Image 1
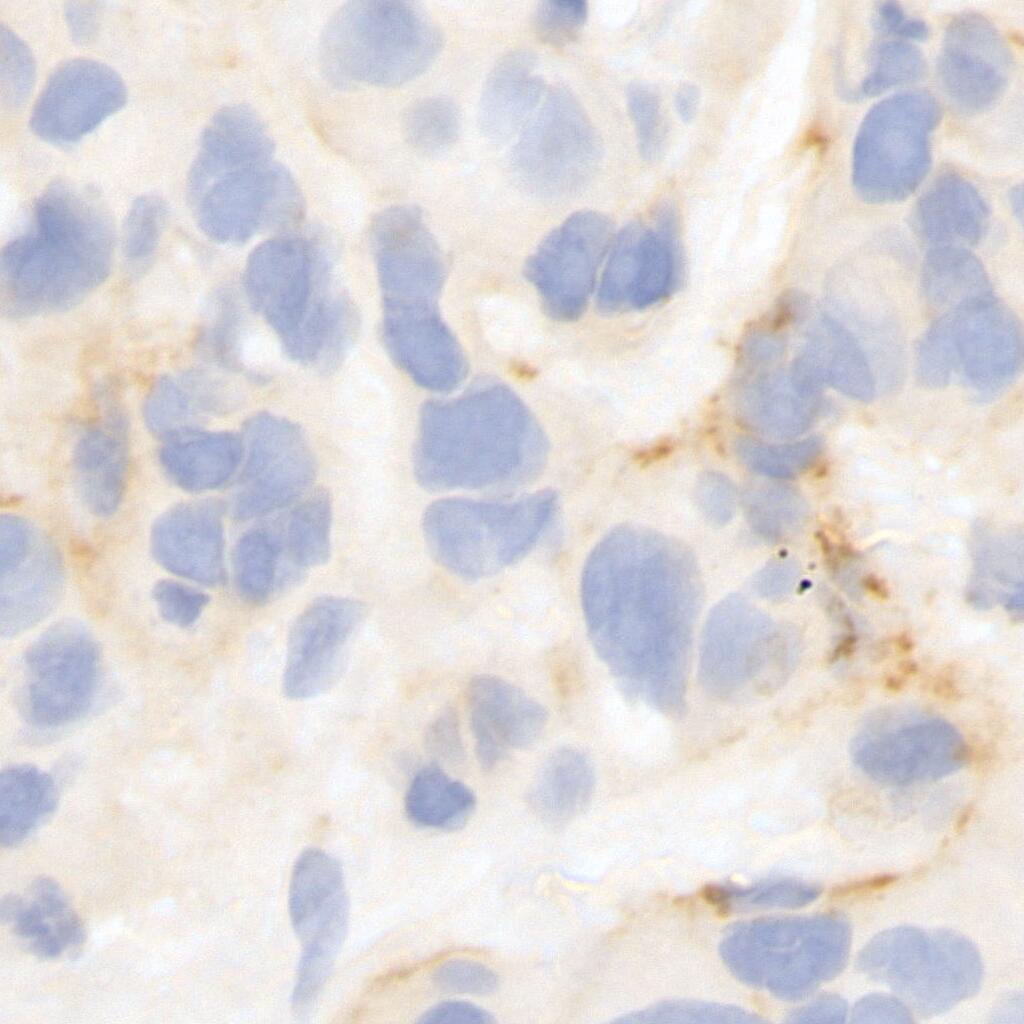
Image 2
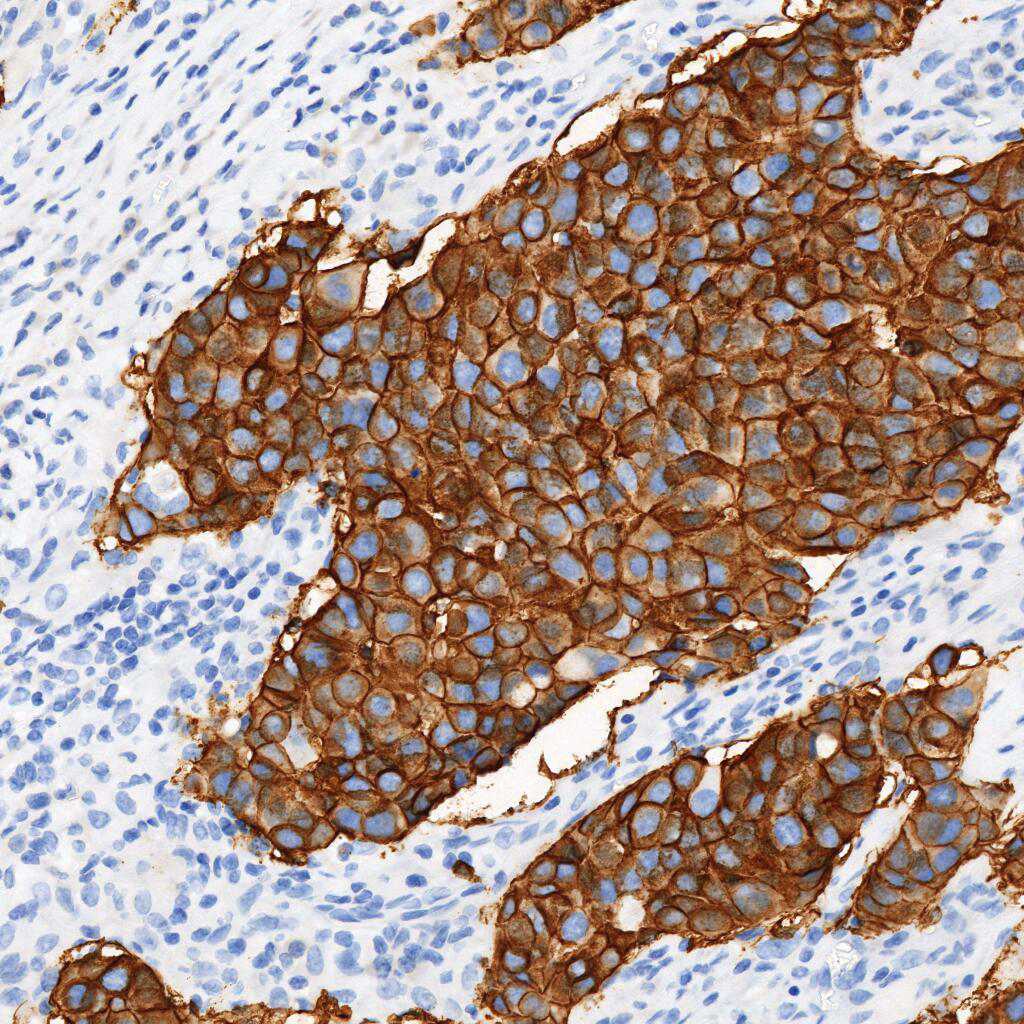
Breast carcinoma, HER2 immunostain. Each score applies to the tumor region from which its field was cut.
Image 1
{"region_her2_ihc_score": "1+", "interpretation": "negative"}
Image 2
{"region_her2_ihc_score": "3+", "interpretation": "positive"}